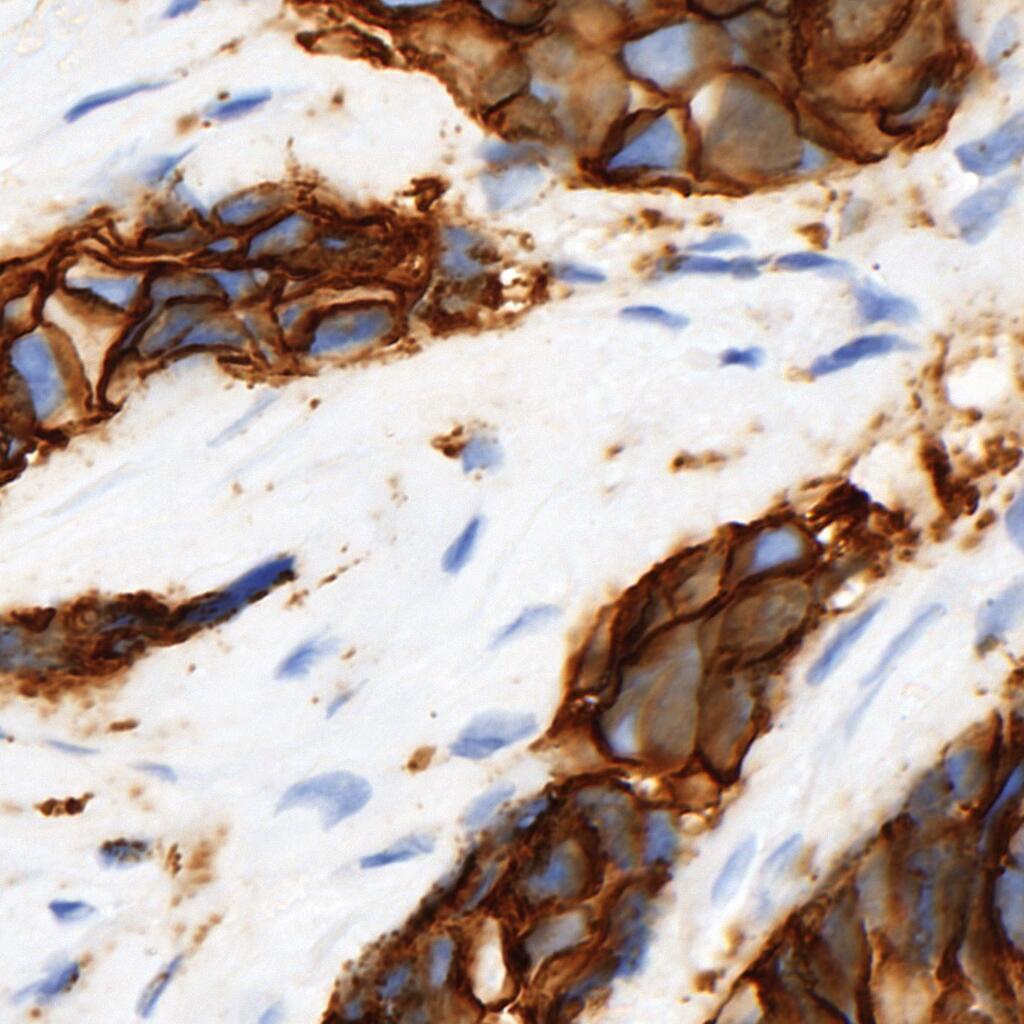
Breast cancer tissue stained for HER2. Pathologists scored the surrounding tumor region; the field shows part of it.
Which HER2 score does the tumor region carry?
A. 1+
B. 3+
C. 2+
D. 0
B. 3+